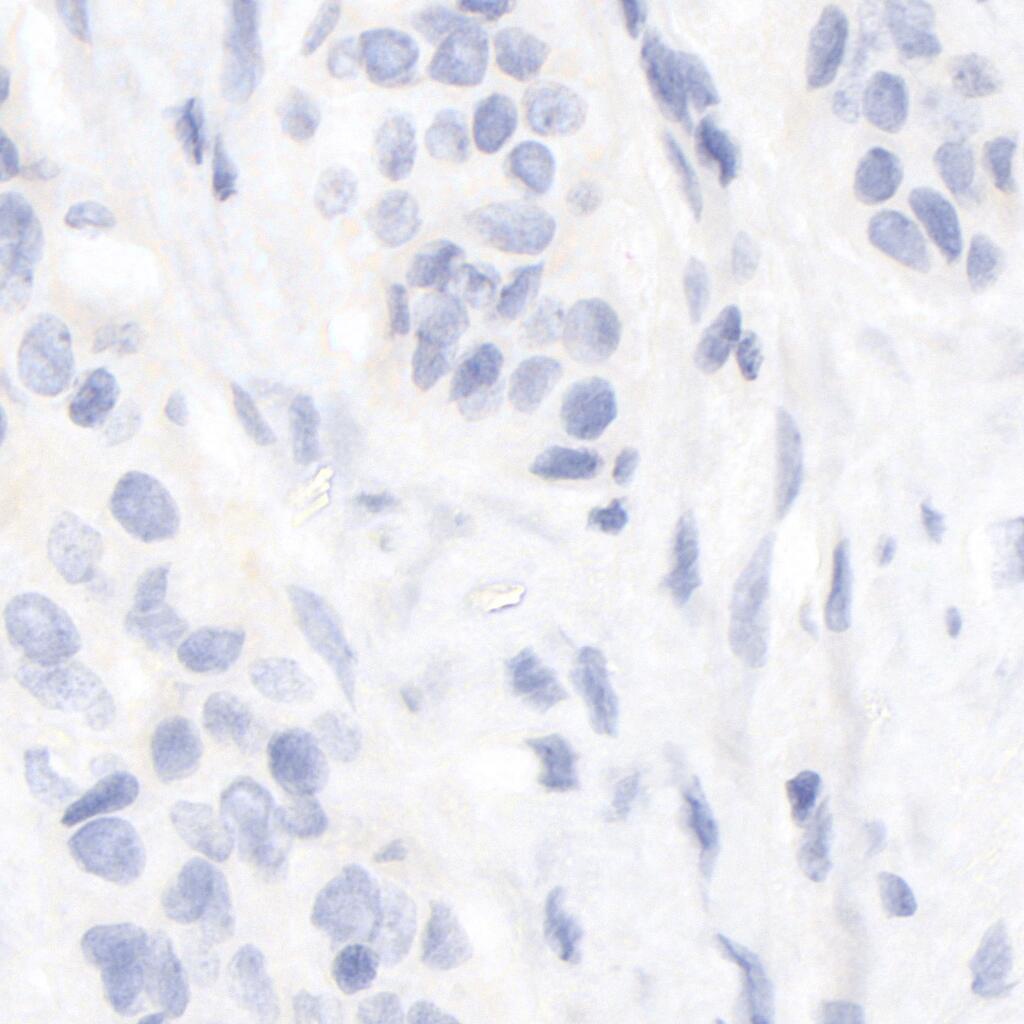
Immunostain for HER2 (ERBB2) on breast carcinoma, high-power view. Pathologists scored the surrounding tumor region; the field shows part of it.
{"region_her2_score": "0", "interpretation": "negative"}